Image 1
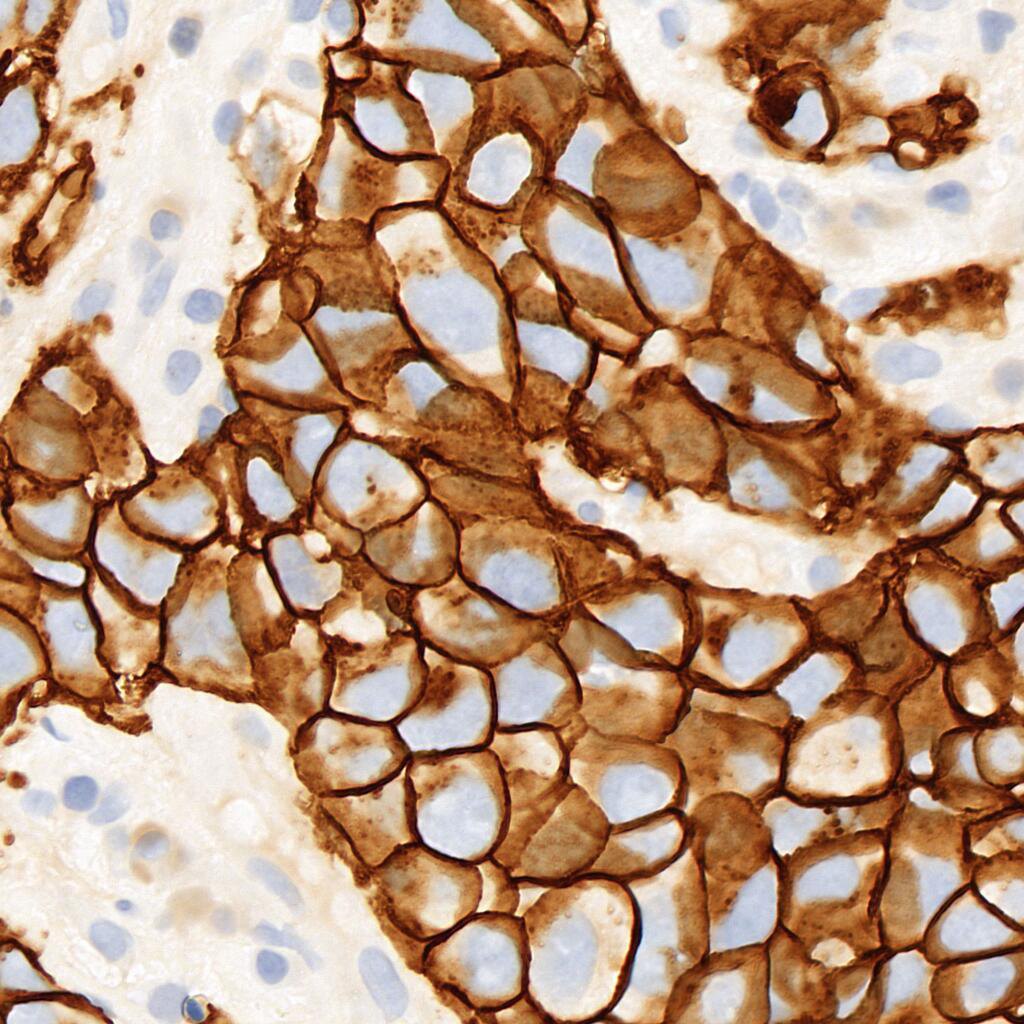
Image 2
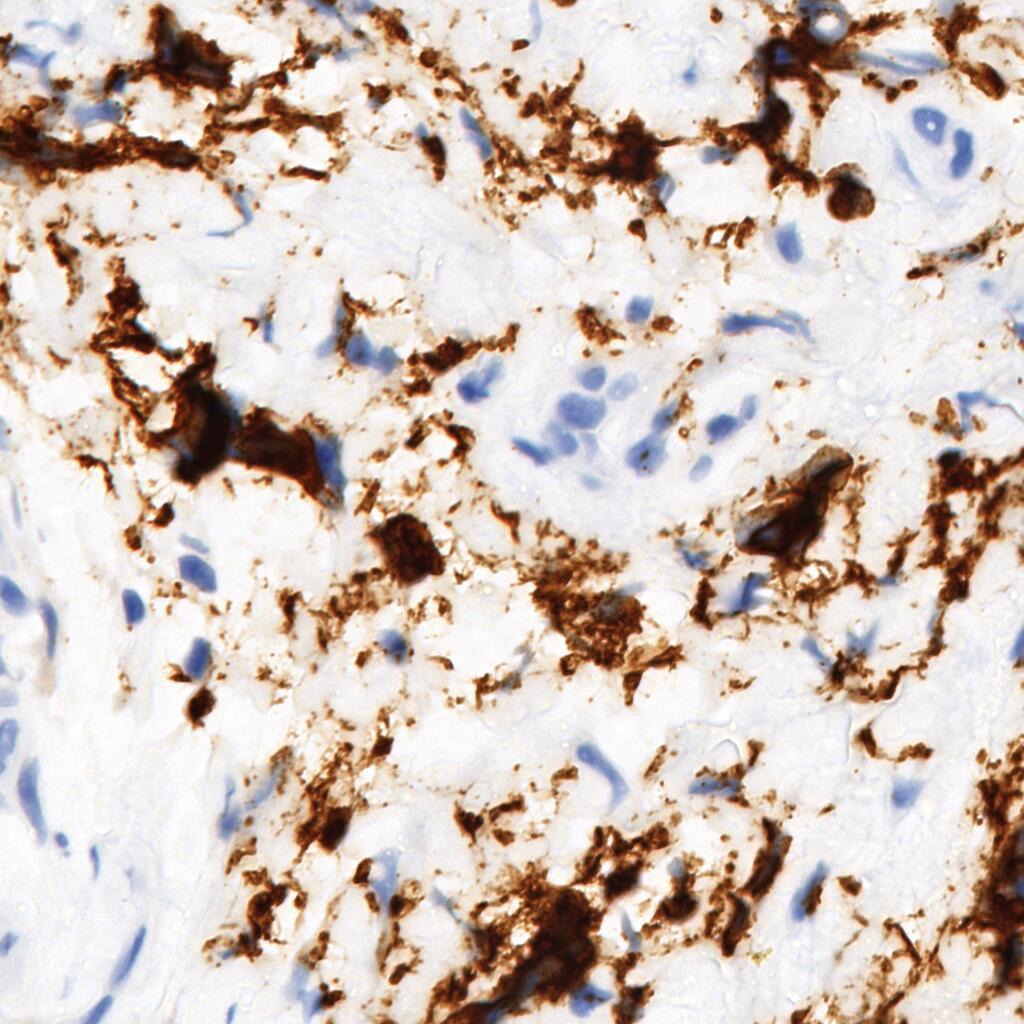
Breast cancer tissue stained for HER2.
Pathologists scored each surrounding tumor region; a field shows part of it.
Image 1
The region is positive for HER2 by immunohistochemistry (score 3+).
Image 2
IHC score of the tumor region: 3+ (positive).